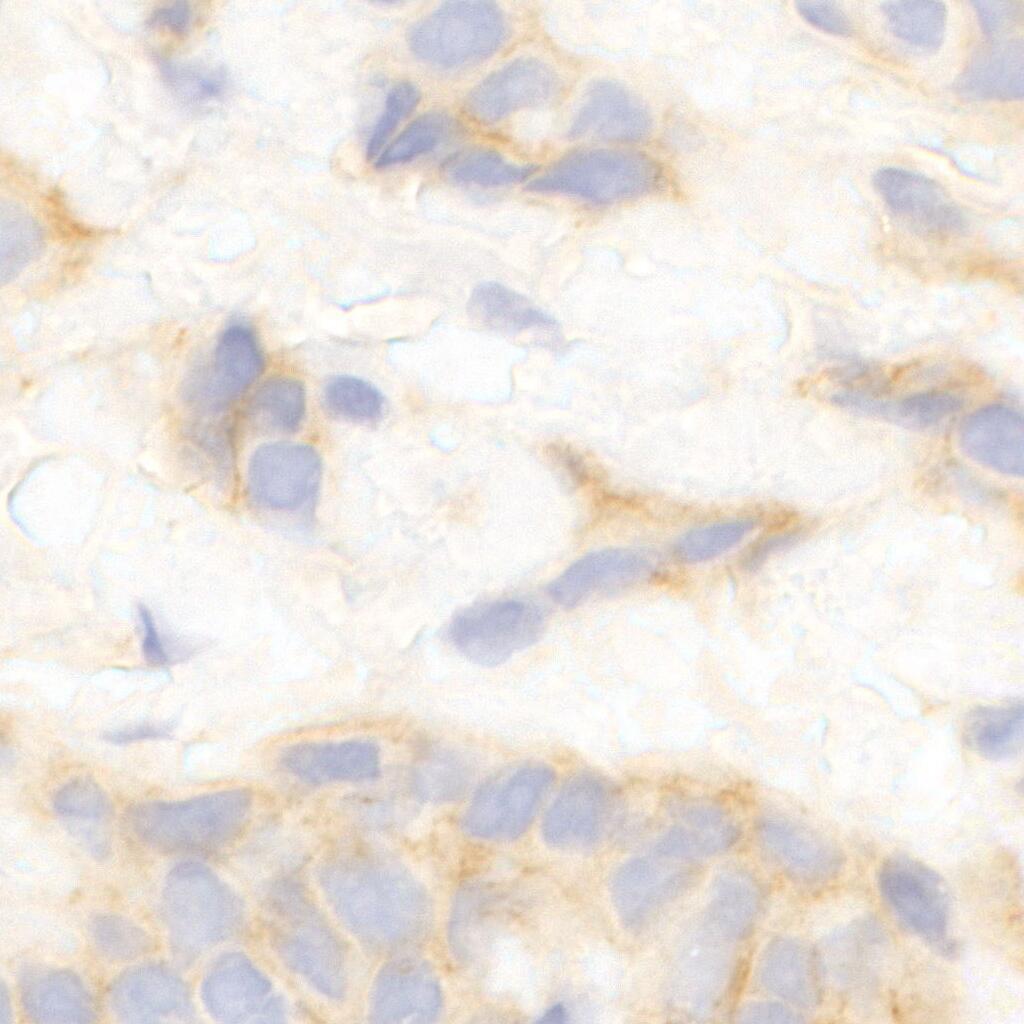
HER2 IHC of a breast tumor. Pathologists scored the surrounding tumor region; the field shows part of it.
The region is negative for HER2 by immunohistochemistry (score 1+).